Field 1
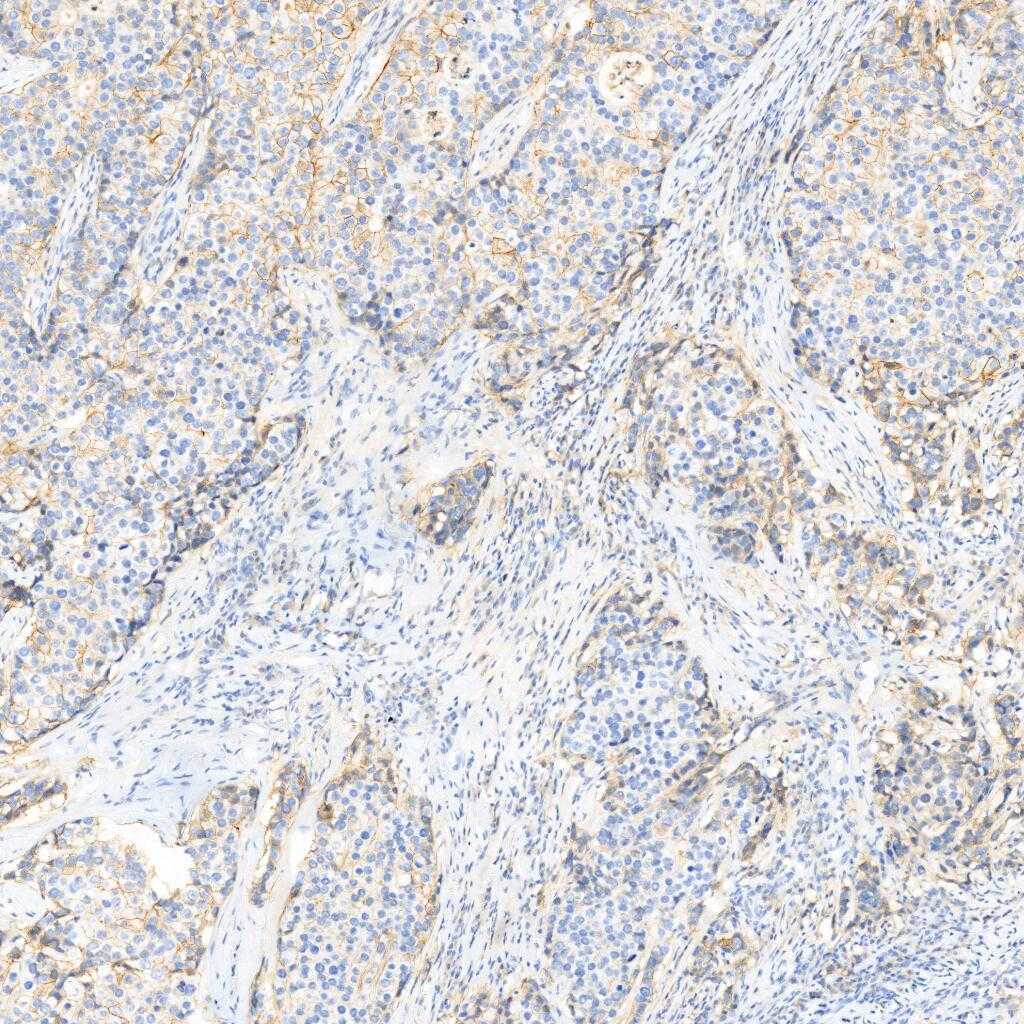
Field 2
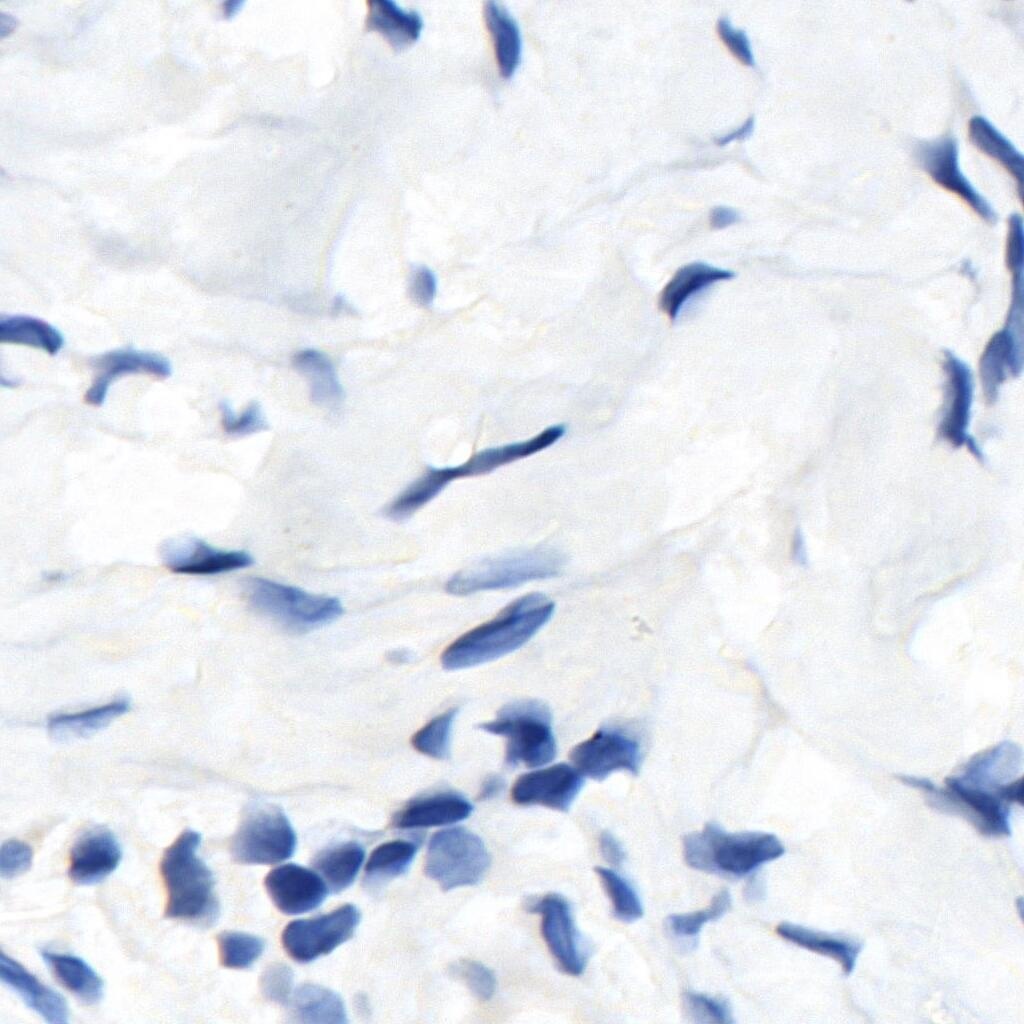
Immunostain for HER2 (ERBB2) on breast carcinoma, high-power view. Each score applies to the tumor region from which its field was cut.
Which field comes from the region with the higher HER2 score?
The region of Field 1 (2+) scores higher than the region of Field 2 (0).
Field 1: equivocal.
Field 2: negative.